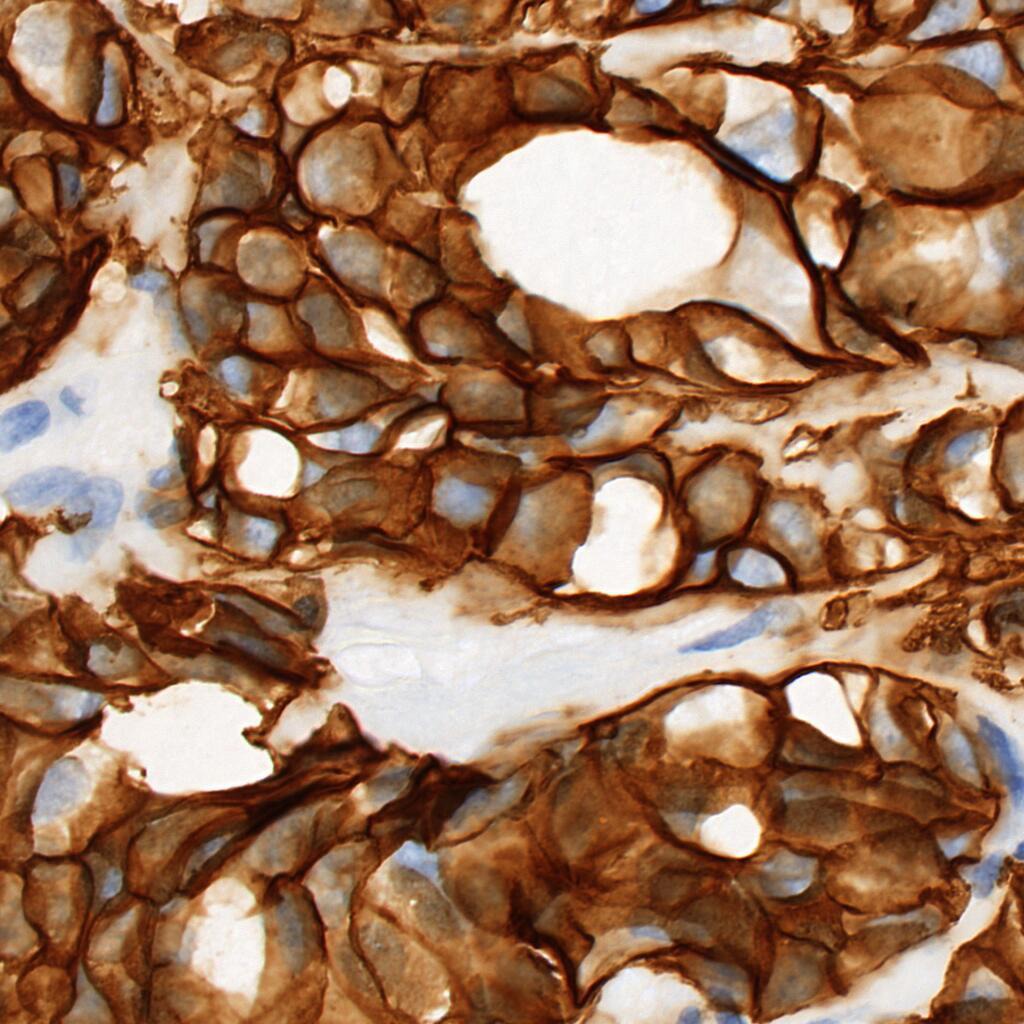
HER2 IHC of a breast tumor.
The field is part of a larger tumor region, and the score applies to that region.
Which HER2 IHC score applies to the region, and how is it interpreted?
The region scores 3+, which is positive.